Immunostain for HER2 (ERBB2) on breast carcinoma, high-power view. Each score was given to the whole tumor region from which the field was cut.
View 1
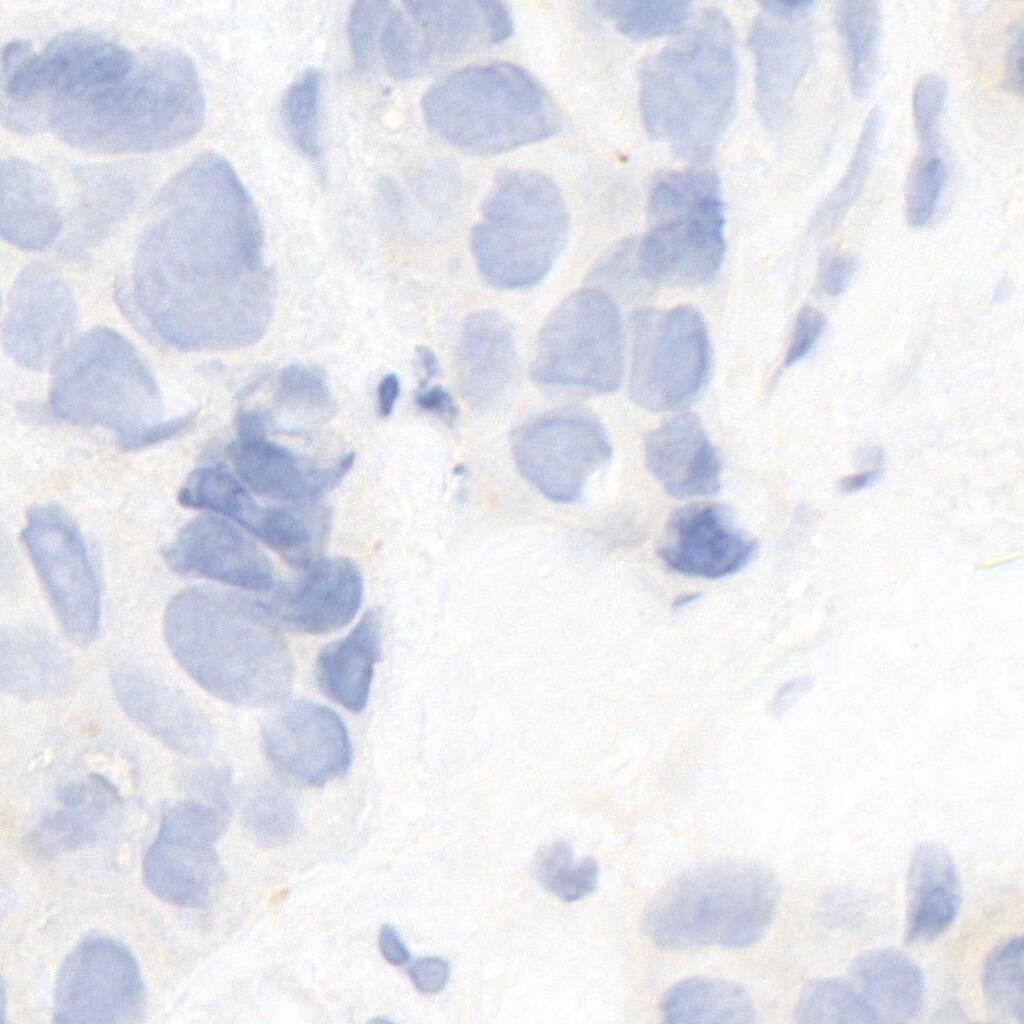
The region is negative for HER2 by immunohistochemistry (score 0). One field does not decide a patient's score, which is read over all tumor cells in the specimen.
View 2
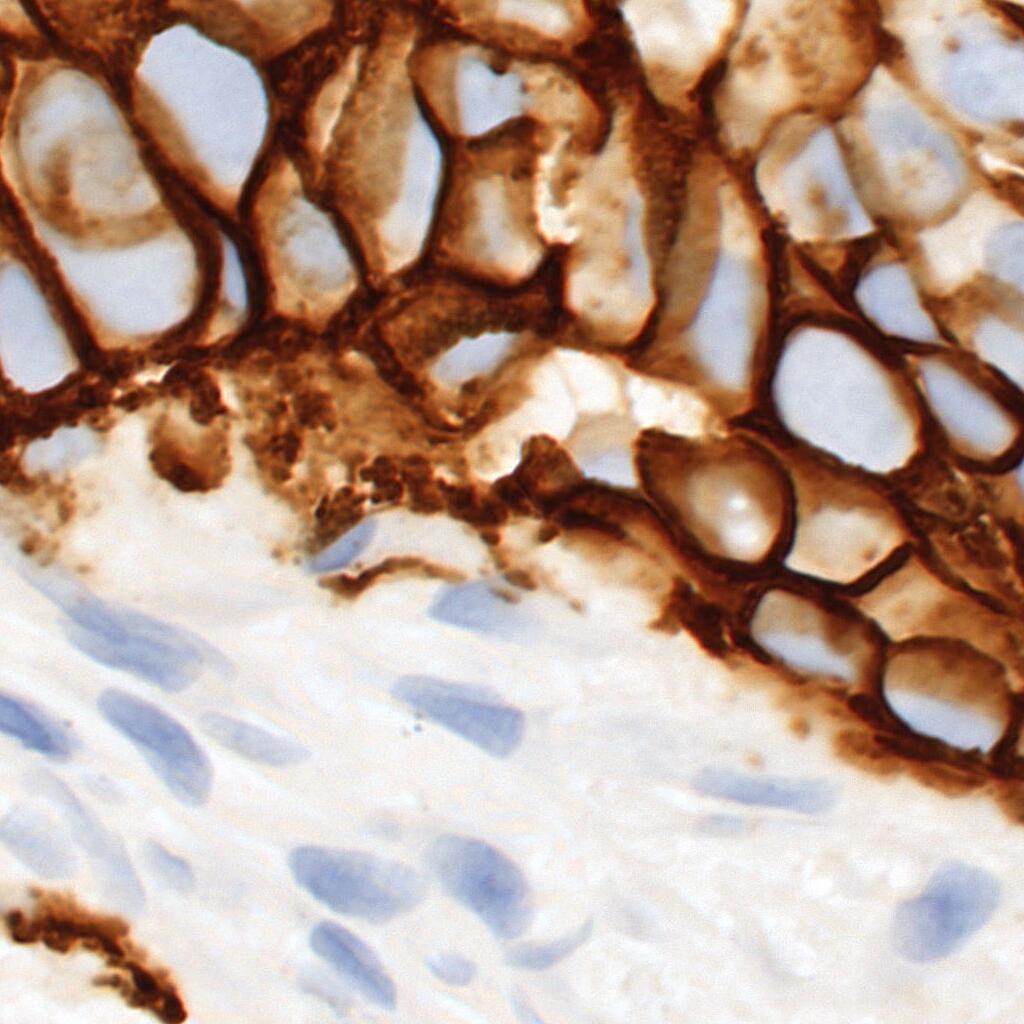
The region scores 3+, a score defined as intense, complete circumferential membrane staining in over 10% of tumor cells. The result is positive.